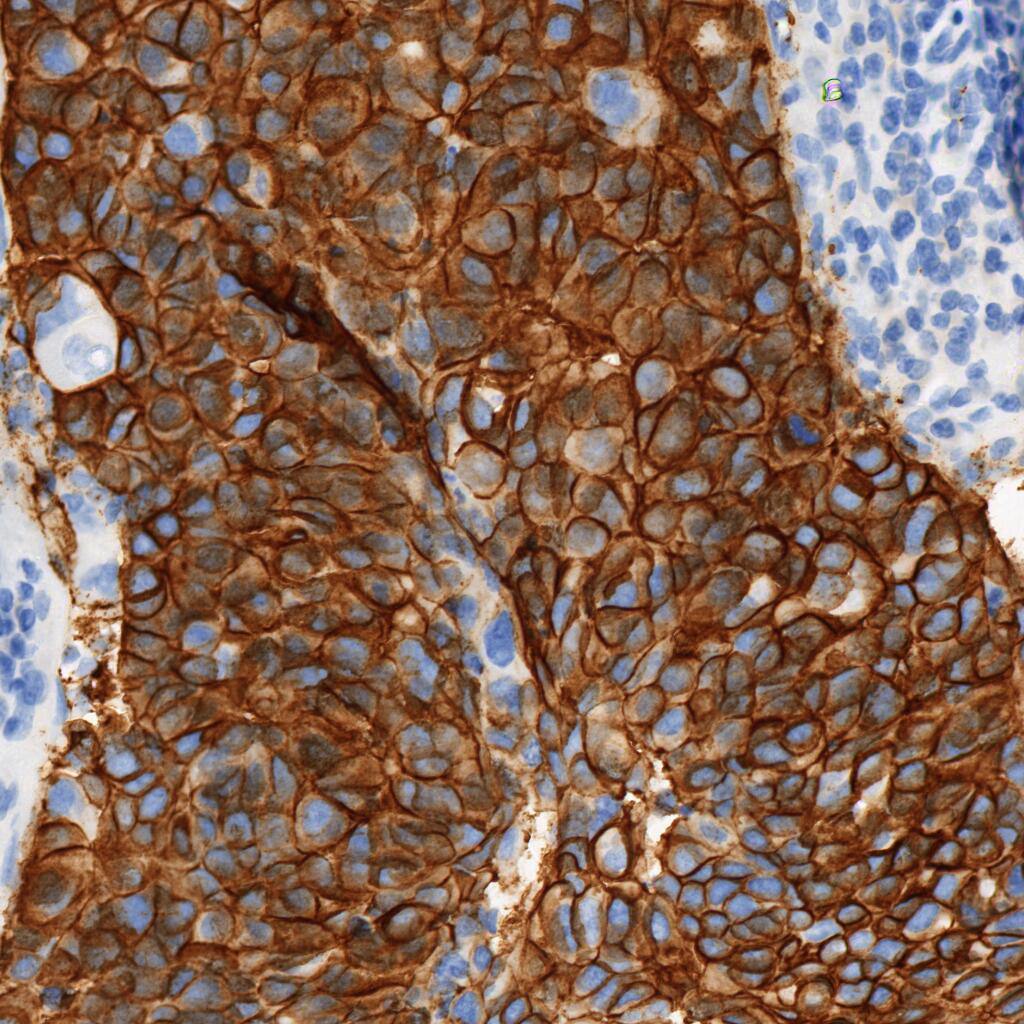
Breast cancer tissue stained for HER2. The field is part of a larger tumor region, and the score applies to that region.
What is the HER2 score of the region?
Region's HER2 IHC score: 3+ (positive).